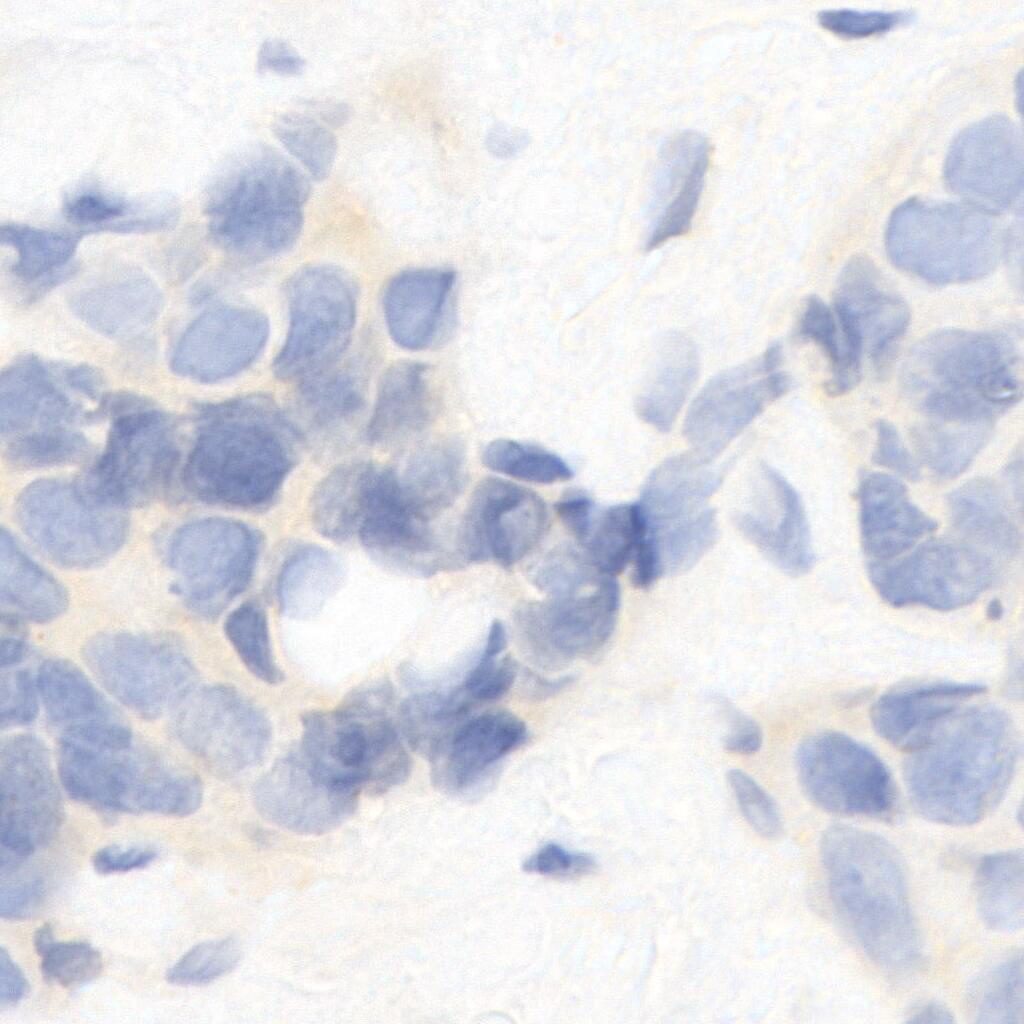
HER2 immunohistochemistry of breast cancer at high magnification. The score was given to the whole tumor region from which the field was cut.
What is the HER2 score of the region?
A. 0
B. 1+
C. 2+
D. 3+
A. 0